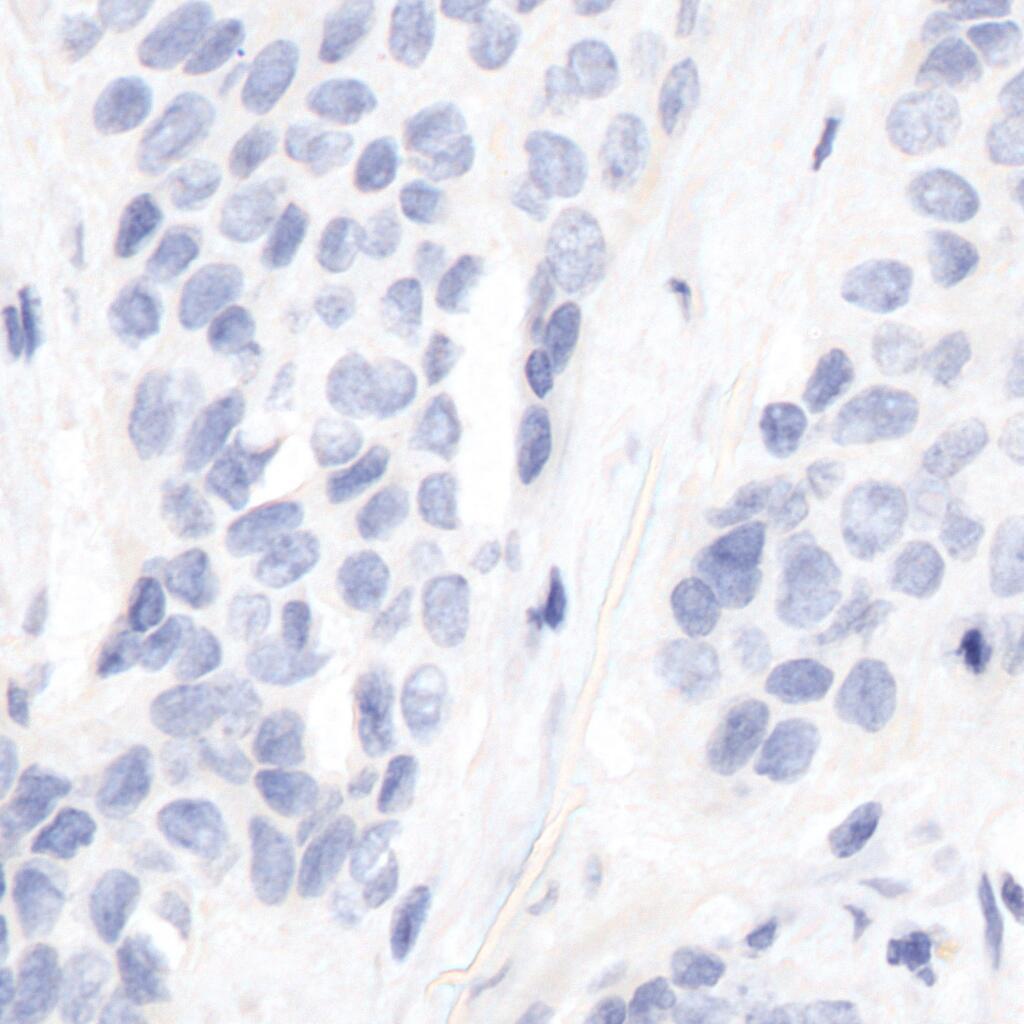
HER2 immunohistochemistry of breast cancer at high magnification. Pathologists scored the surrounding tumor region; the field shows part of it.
The region scores 0, which is negative.